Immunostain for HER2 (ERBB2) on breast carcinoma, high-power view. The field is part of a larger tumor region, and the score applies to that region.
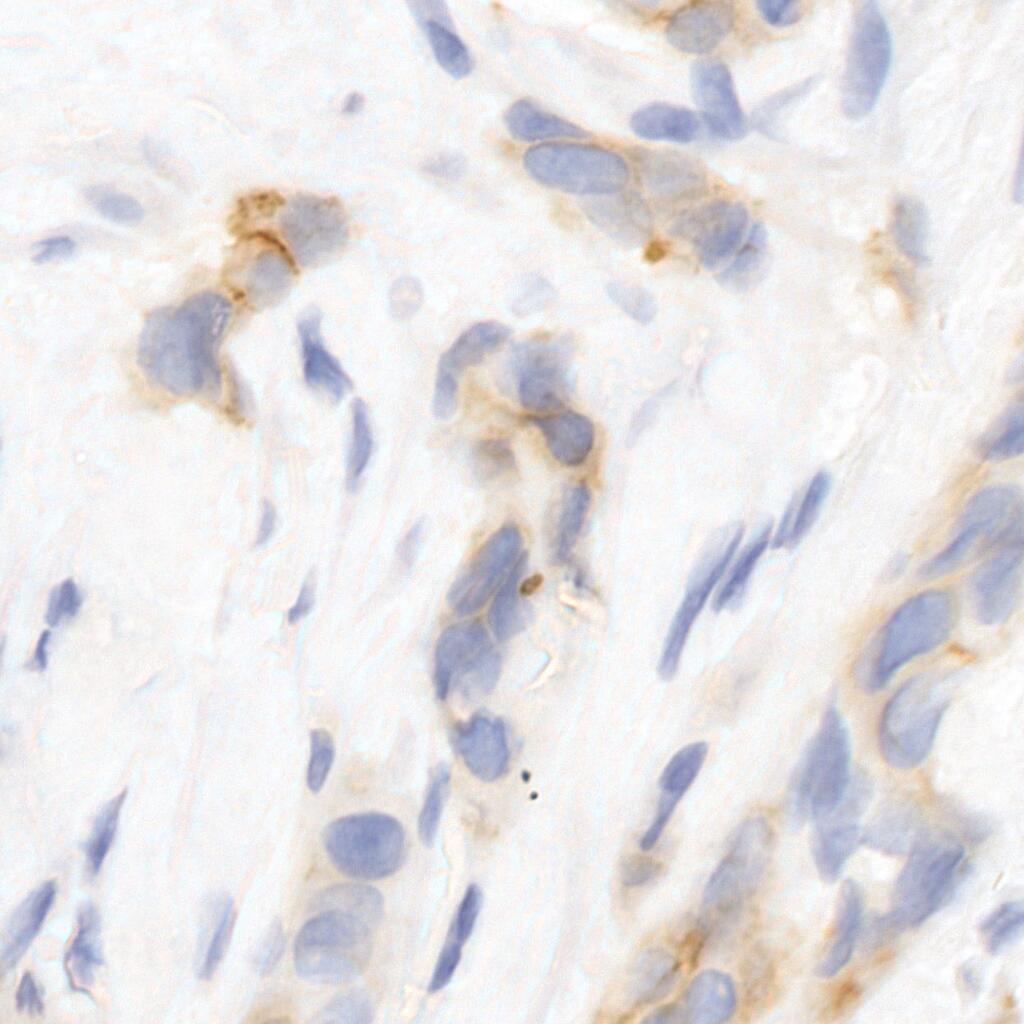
The region scores 1+, a score defined as faint or weak, incomplete membrane staining. The result is negative.